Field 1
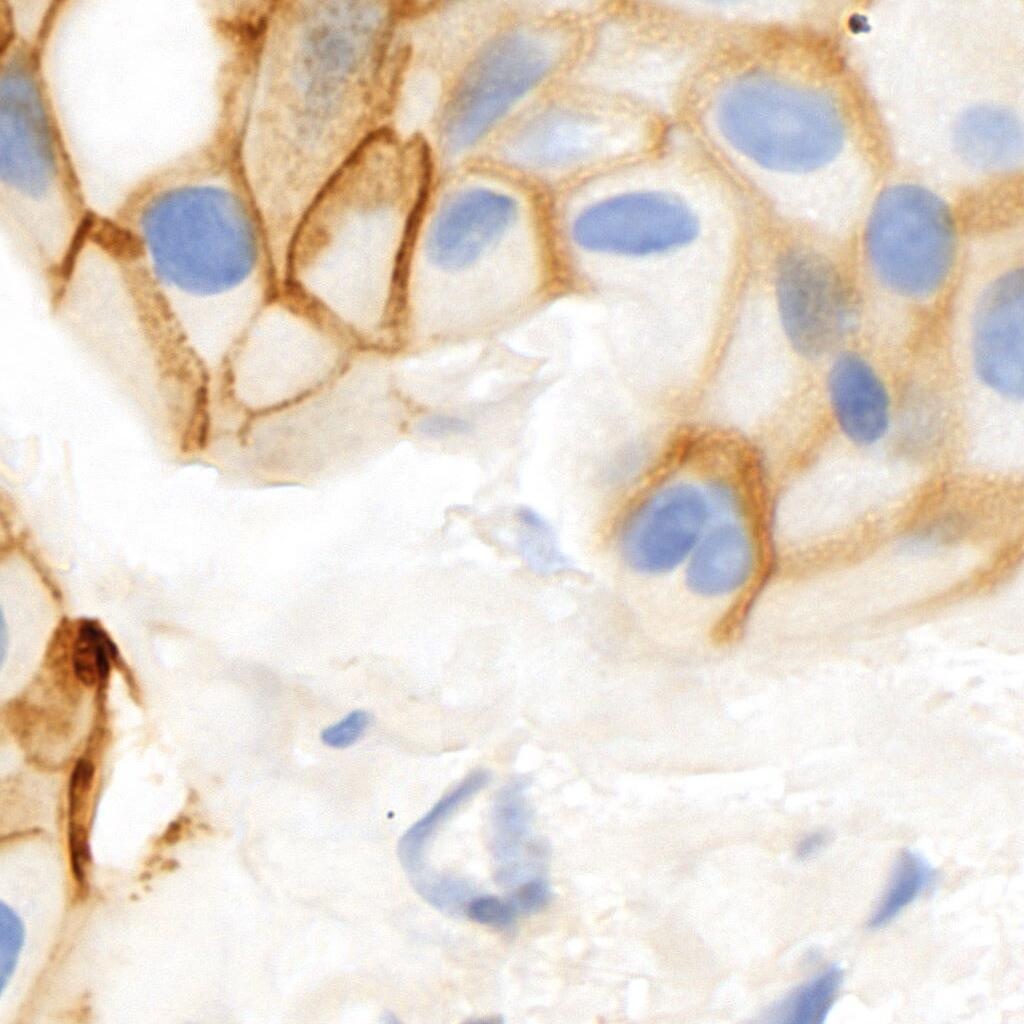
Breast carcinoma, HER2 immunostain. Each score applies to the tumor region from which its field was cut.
HER2 score of the region: 2+, equivocal.
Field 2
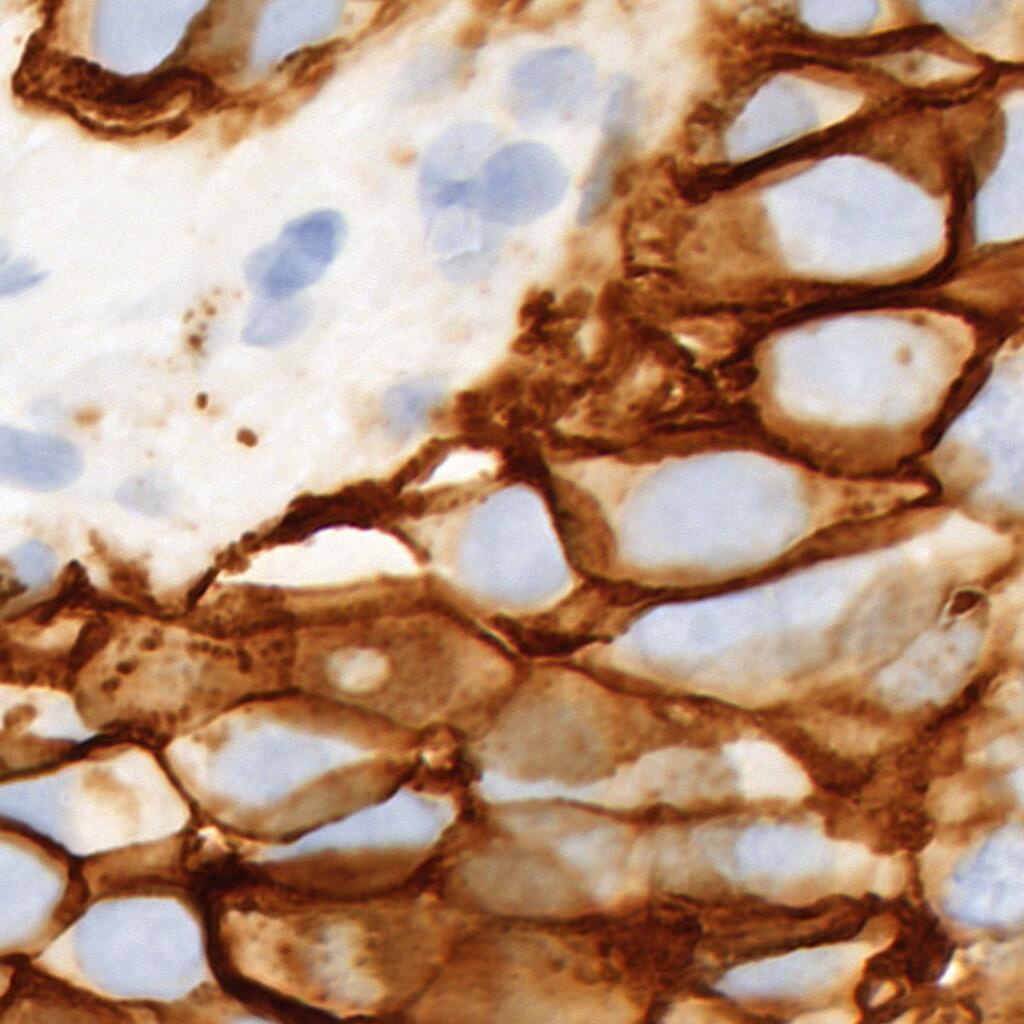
HER2 score of the region: 3+ (positive).
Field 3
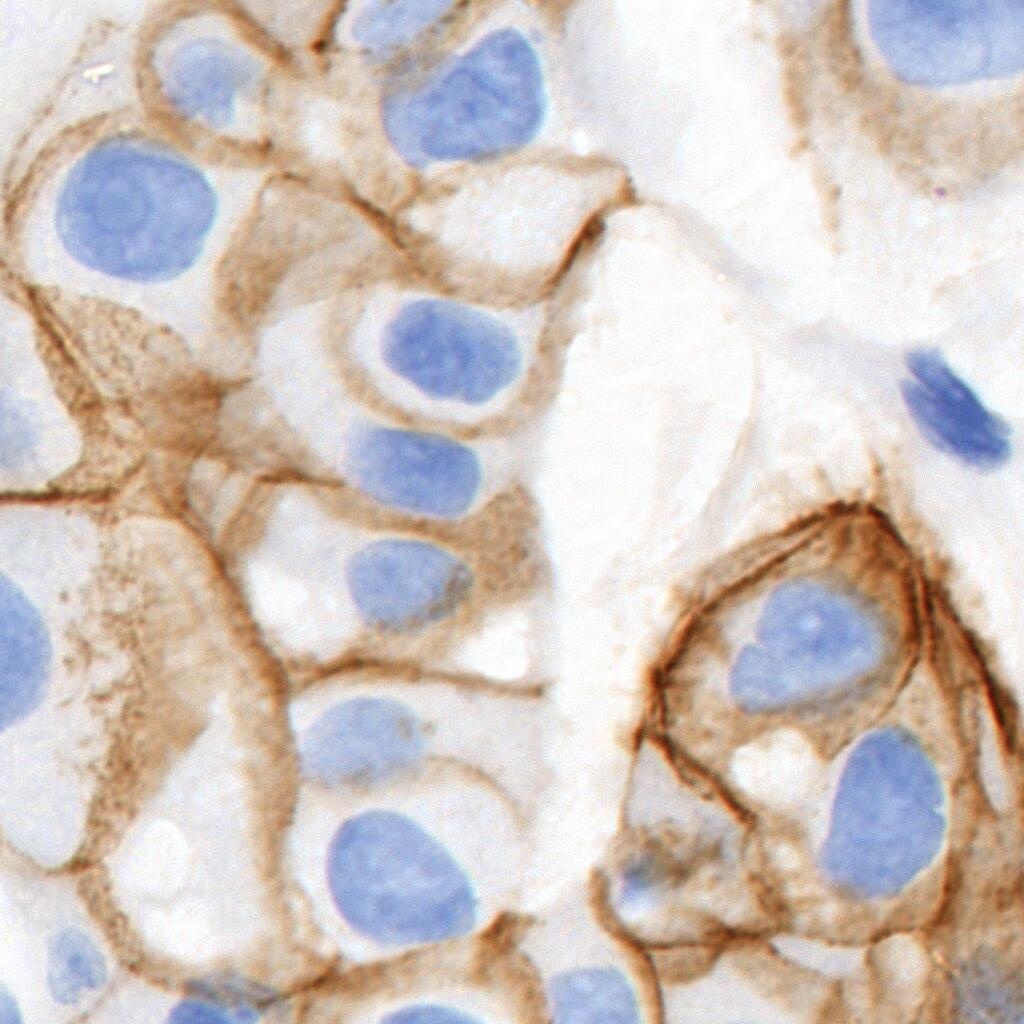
The region scores 2+, which is equivocal.
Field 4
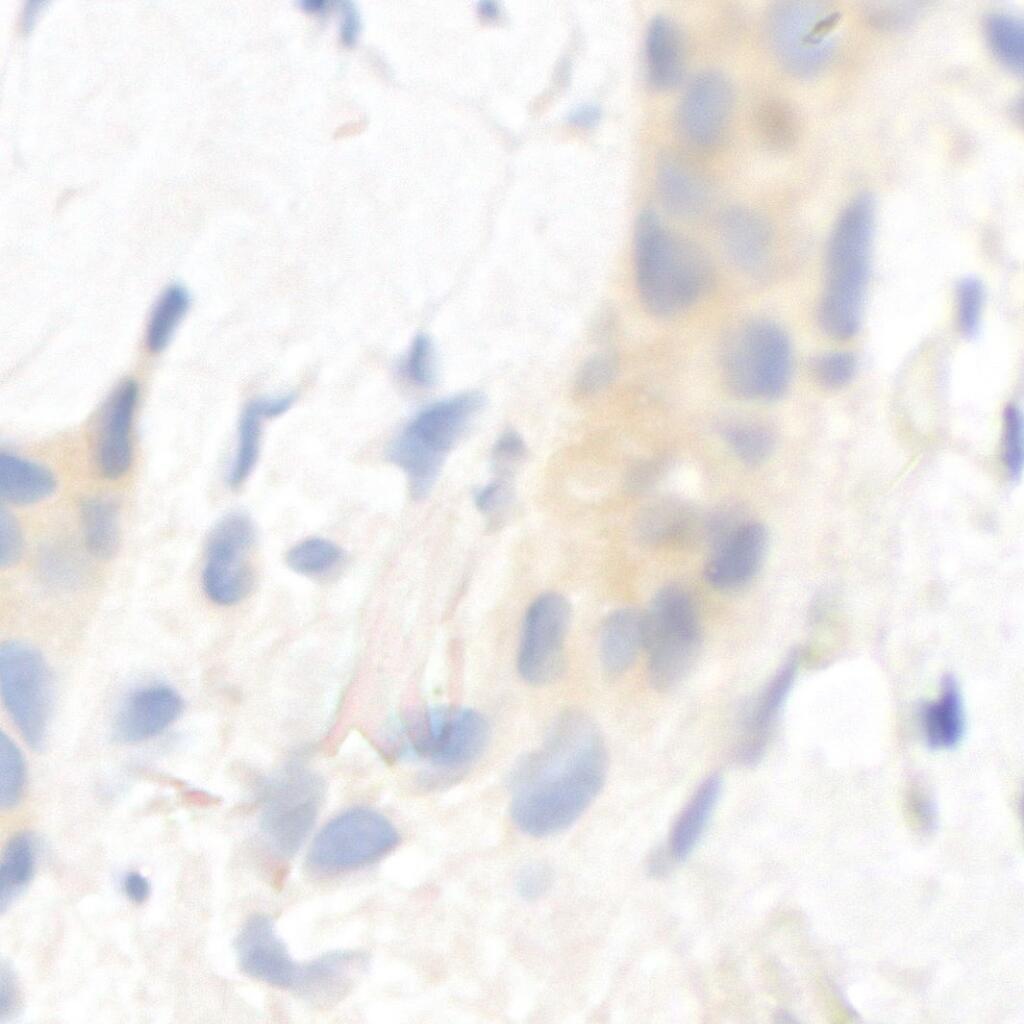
The region is negative for HER2 by immunohistochemistry (score 0).